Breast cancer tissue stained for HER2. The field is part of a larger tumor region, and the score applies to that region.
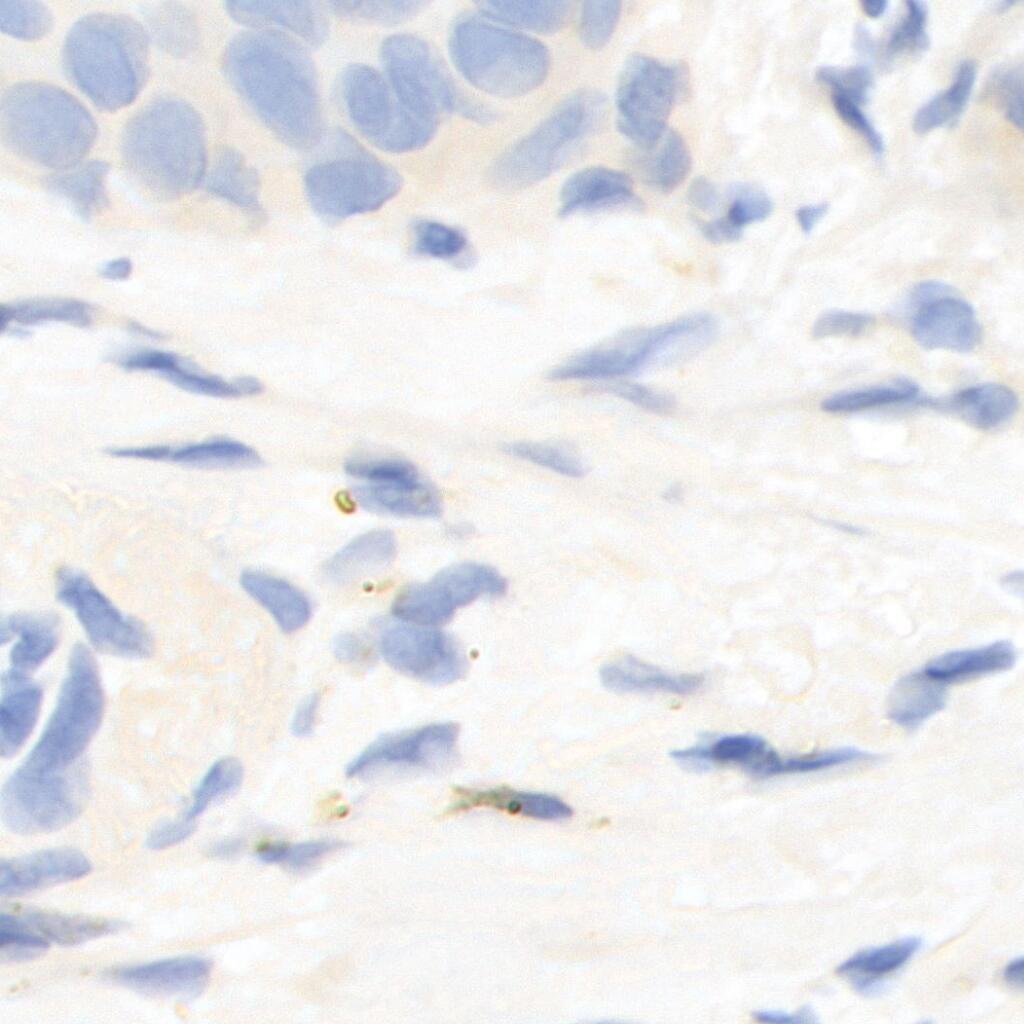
{"region_her2_ihc_score": "0", "interpretation": "negative"}